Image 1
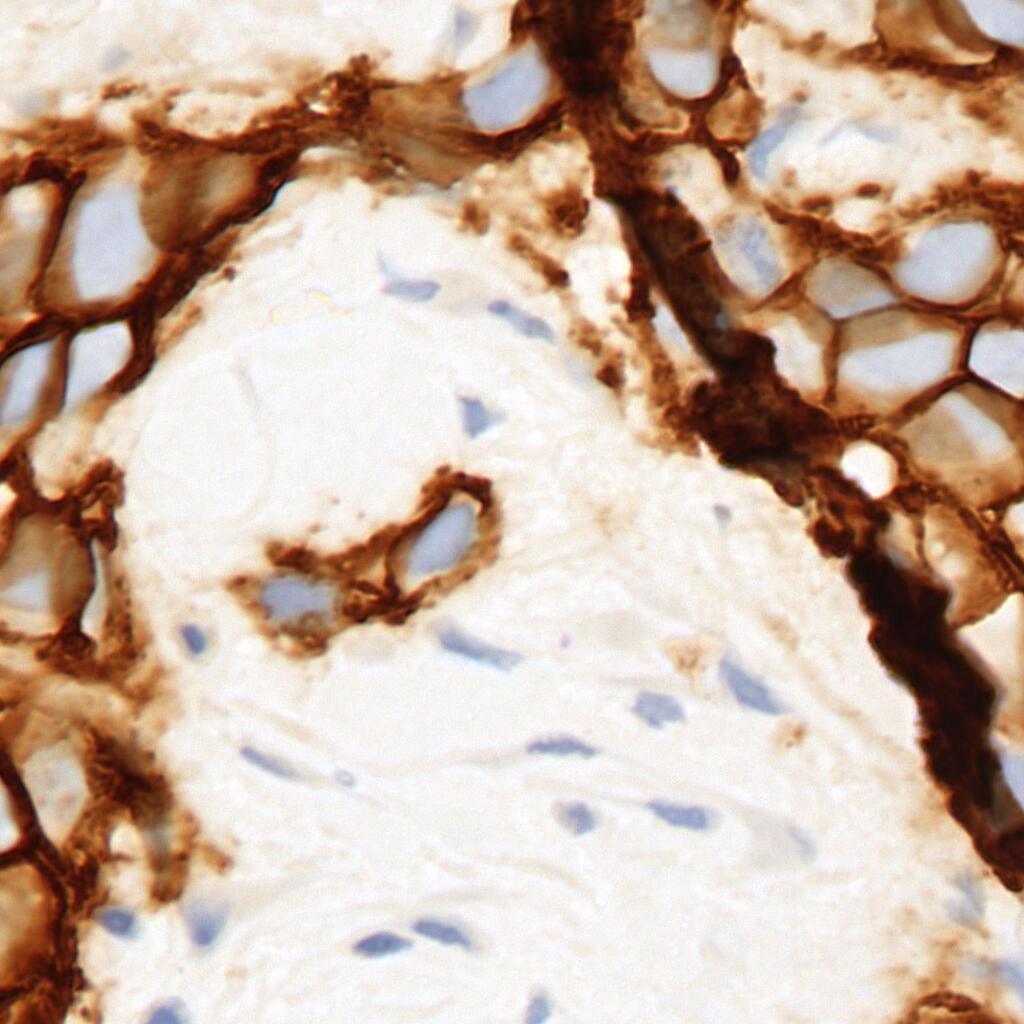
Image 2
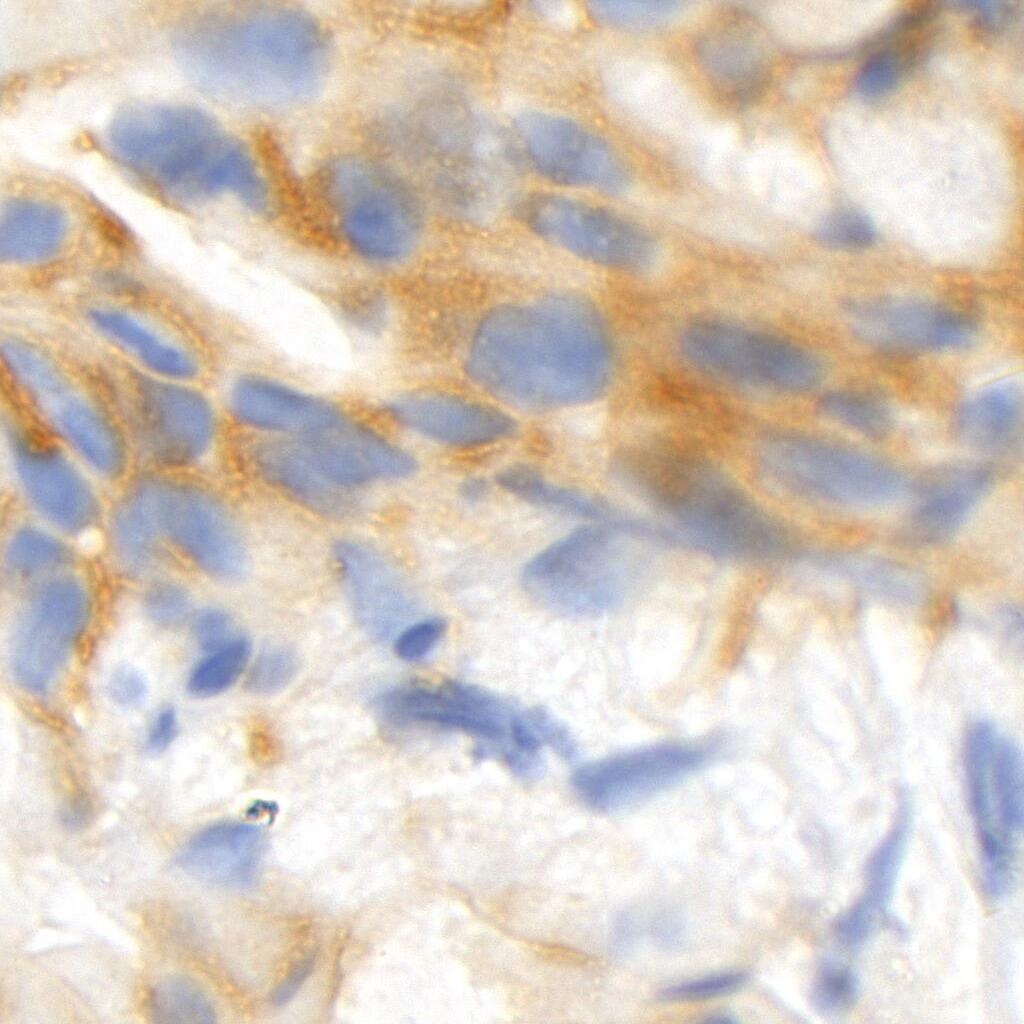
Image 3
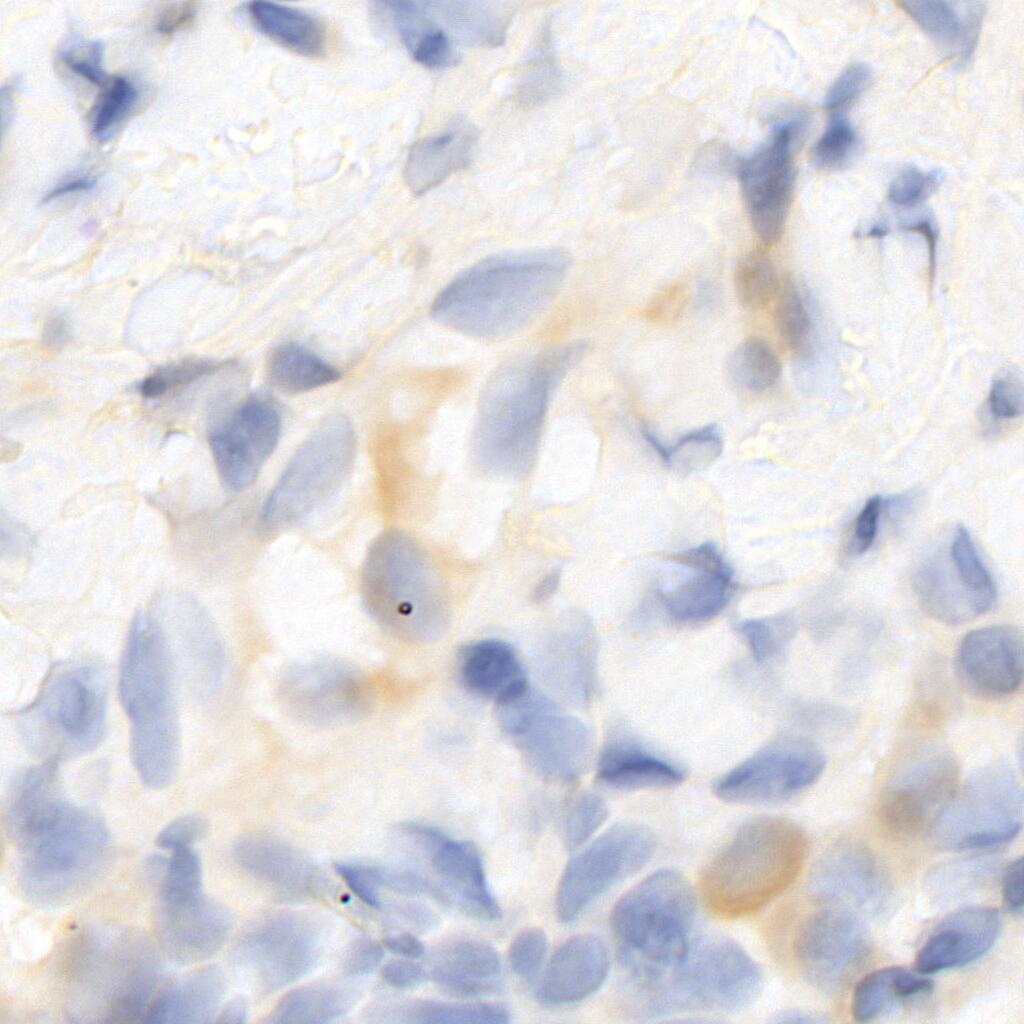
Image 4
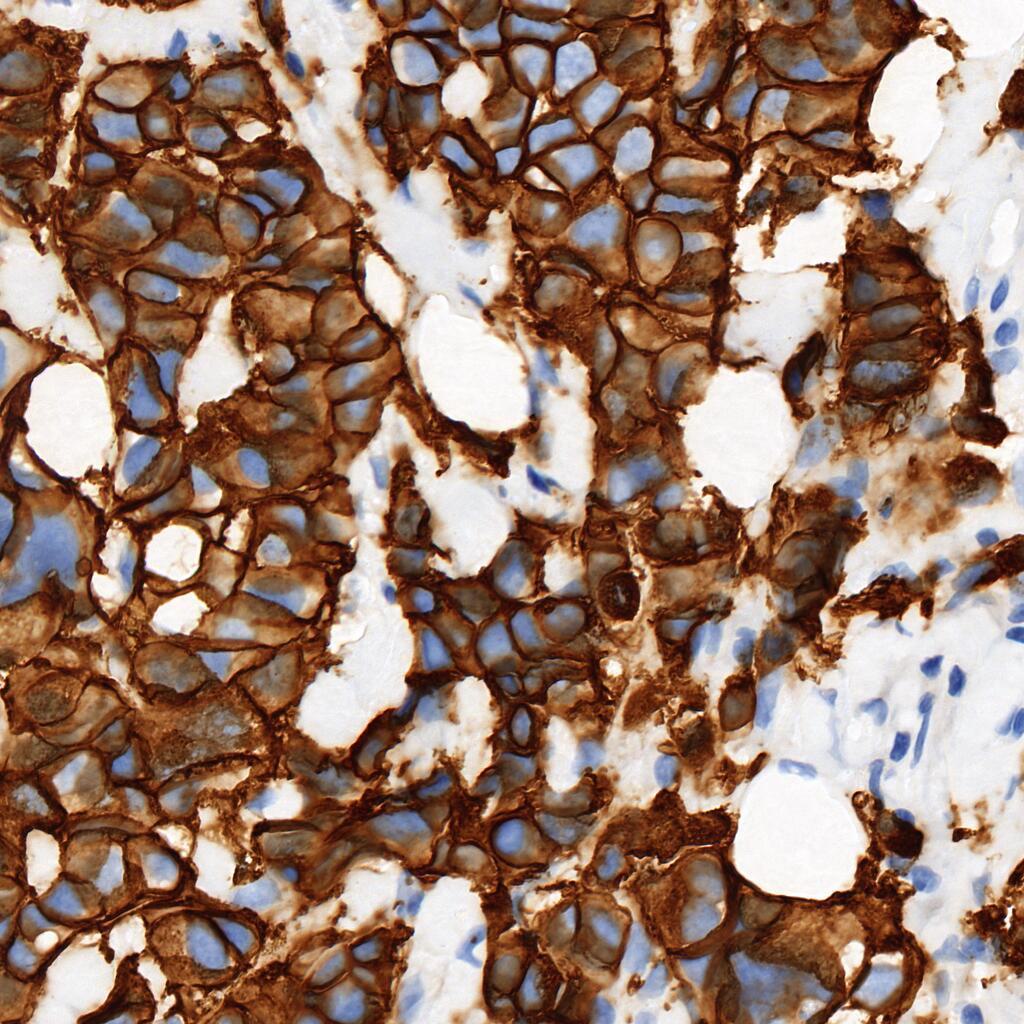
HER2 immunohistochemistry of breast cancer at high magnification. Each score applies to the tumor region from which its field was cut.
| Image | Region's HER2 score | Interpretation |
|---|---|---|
| 1 | 3+ | positive |
| 2 | 2+ | equivocal |
| 3 | 0 | negative |
| 4 | 3+ | positive |